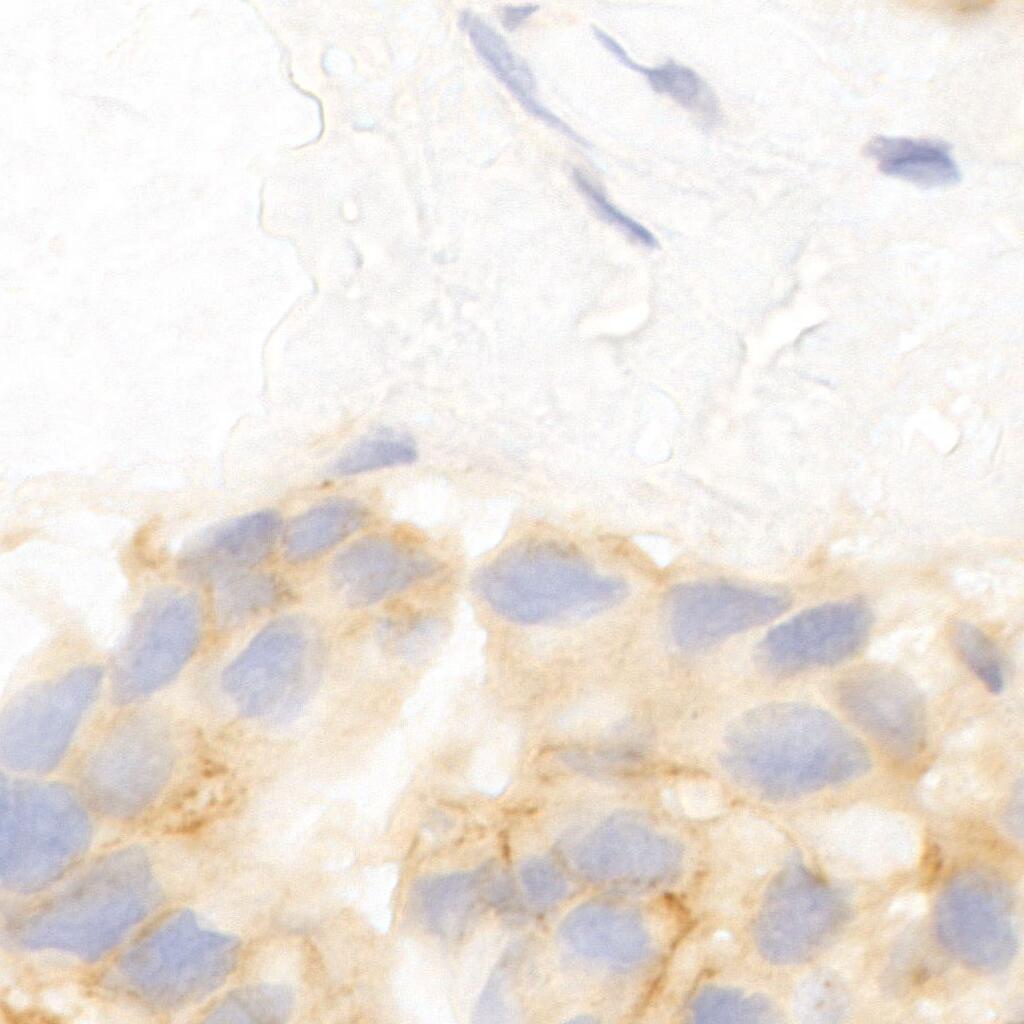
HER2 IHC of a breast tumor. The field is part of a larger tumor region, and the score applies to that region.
The region scores 1+, a score defined as faint or weak, incomplete membrane staining. The result is negative.